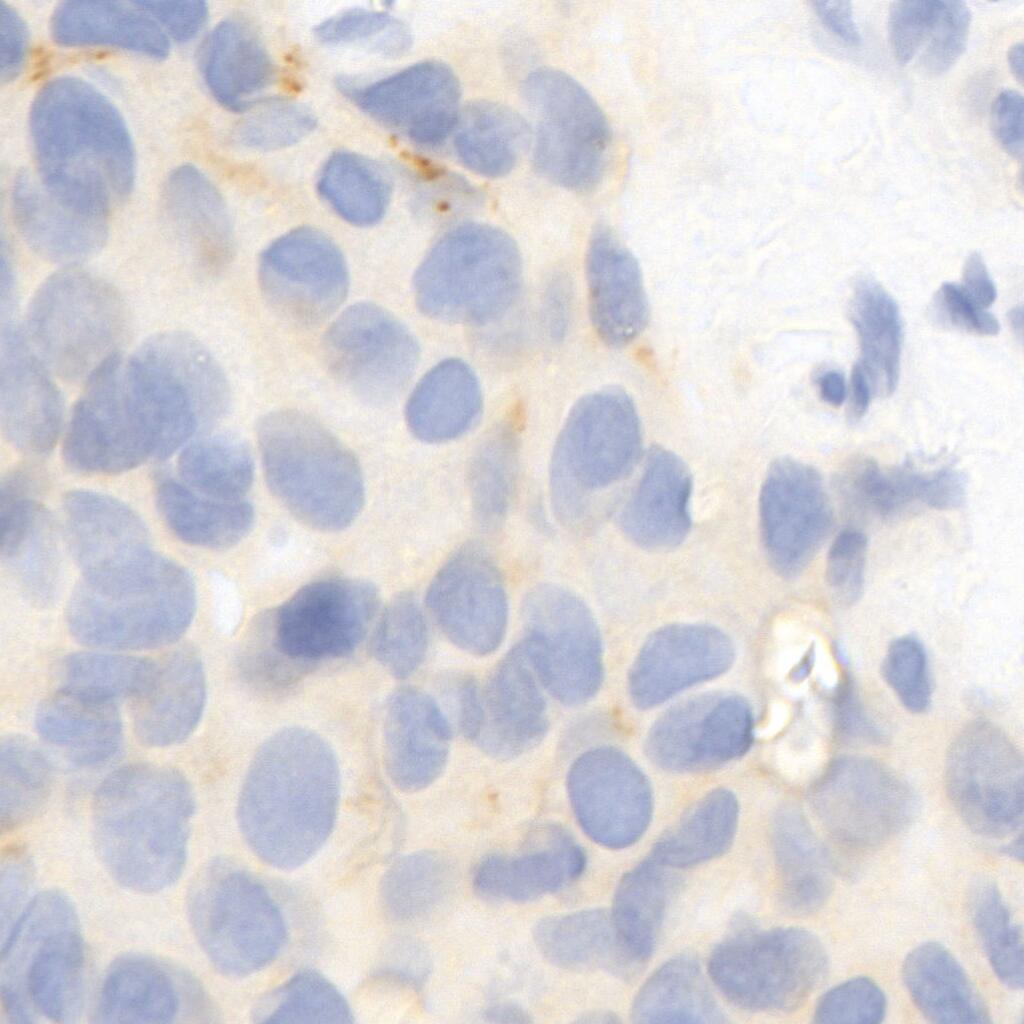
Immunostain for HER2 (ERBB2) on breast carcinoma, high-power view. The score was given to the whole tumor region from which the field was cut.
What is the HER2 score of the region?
The region is negative for HER2 by immunohistochemistry (score 0).